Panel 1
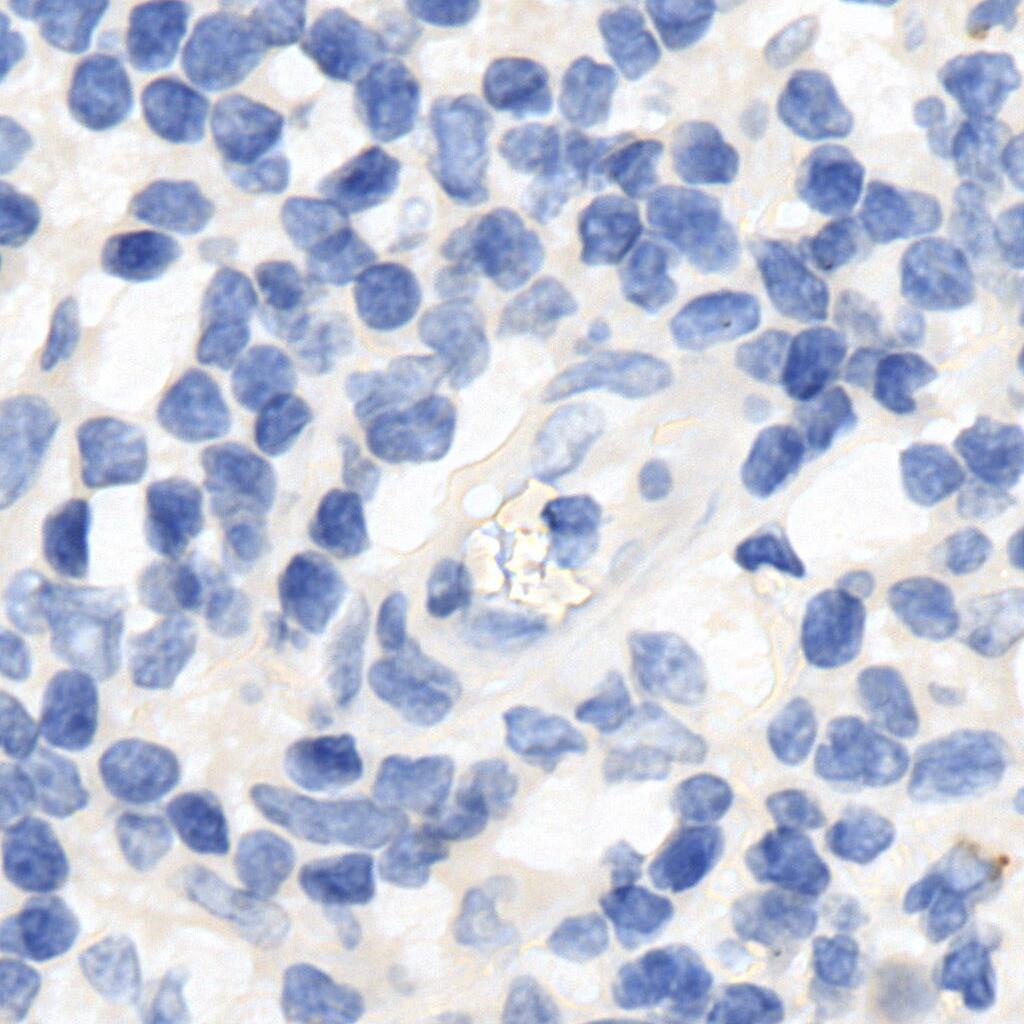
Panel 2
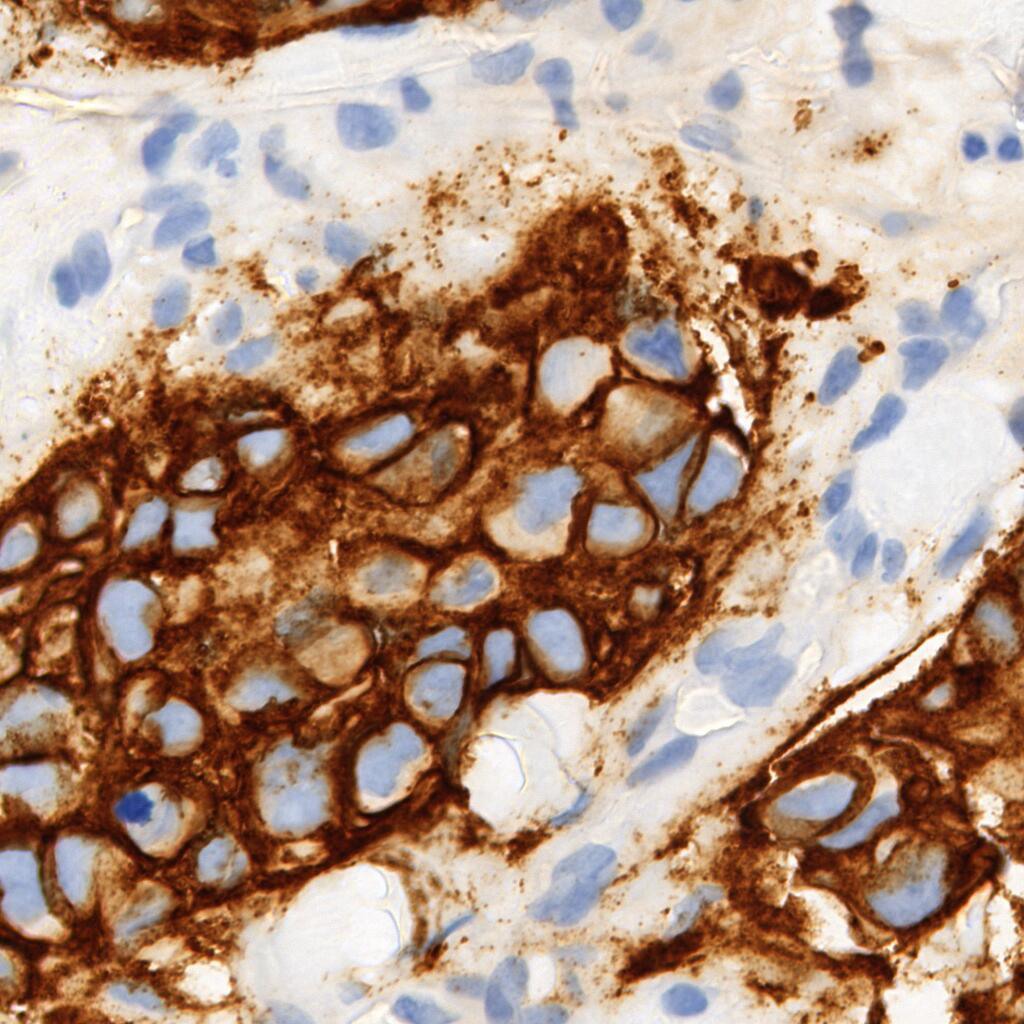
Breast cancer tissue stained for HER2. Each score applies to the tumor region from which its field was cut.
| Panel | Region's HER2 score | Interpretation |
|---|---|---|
| 1 | 0 | negative |
| 2 | 3+ | positive |